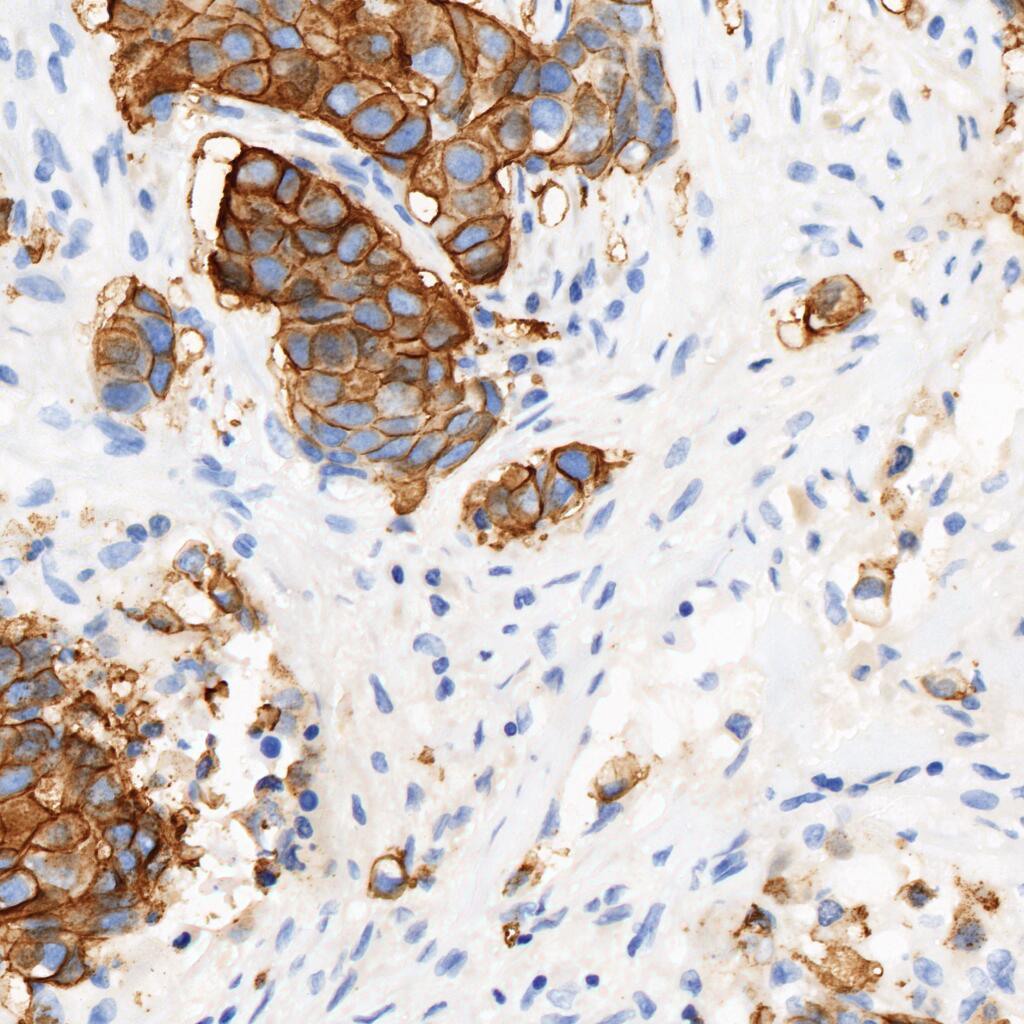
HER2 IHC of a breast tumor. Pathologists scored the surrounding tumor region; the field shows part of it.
The region is positive for HER2 by immunohistochemistry (score 3+).